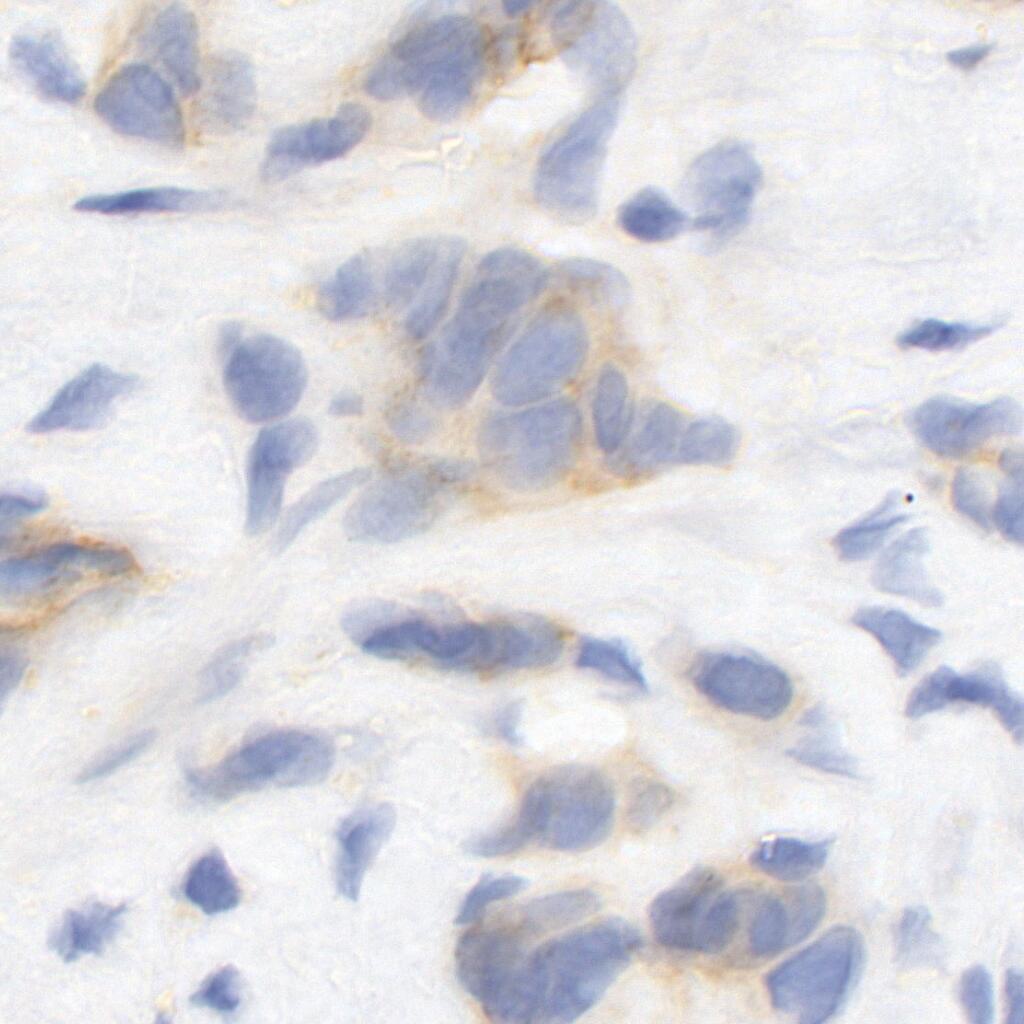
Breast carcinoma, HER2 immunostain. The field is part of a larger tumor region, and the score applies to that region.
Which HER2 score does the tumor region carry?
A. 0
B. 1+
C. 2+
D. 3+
B. 1+